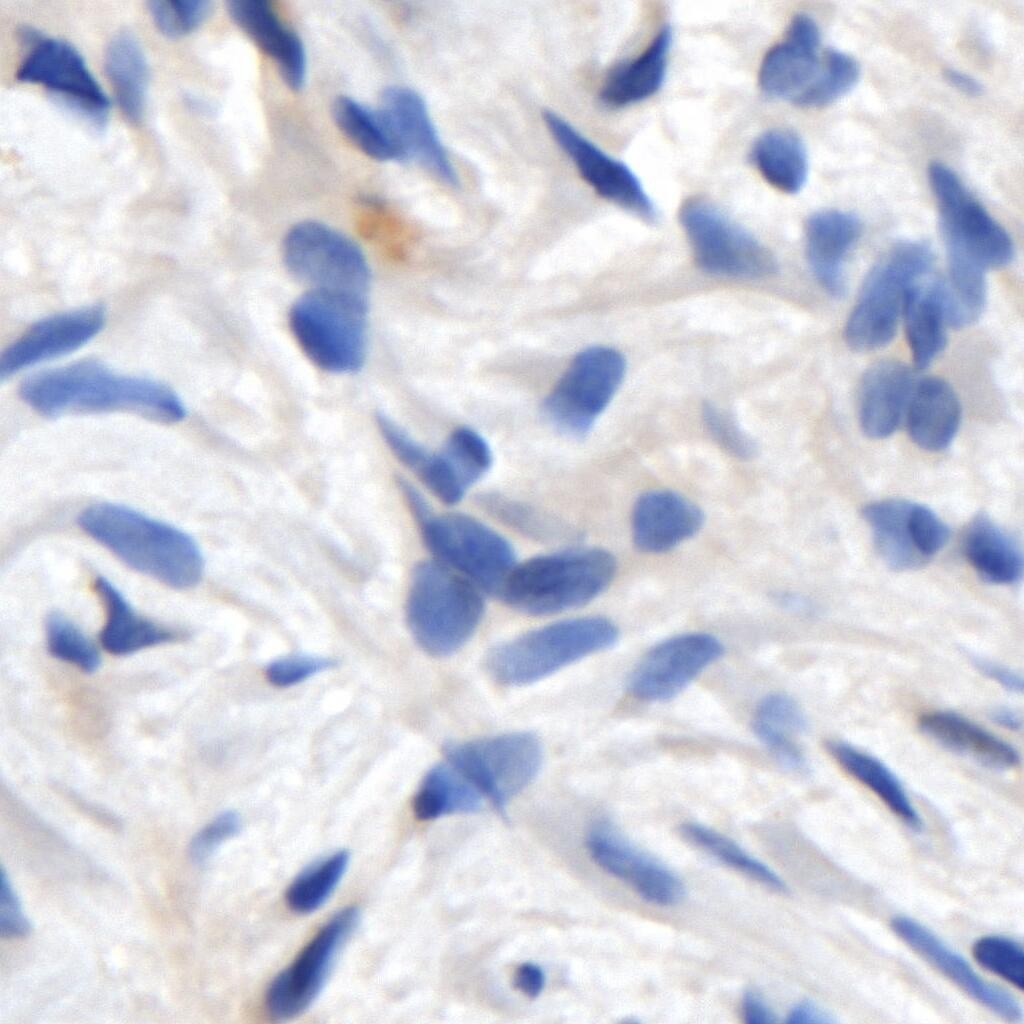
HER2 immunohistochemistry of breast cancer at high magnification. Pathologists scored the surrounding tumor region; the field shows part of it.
The region scores 0, which is negative. One field does not decide a patient's score, which is read over all tumor cells in the specimen.